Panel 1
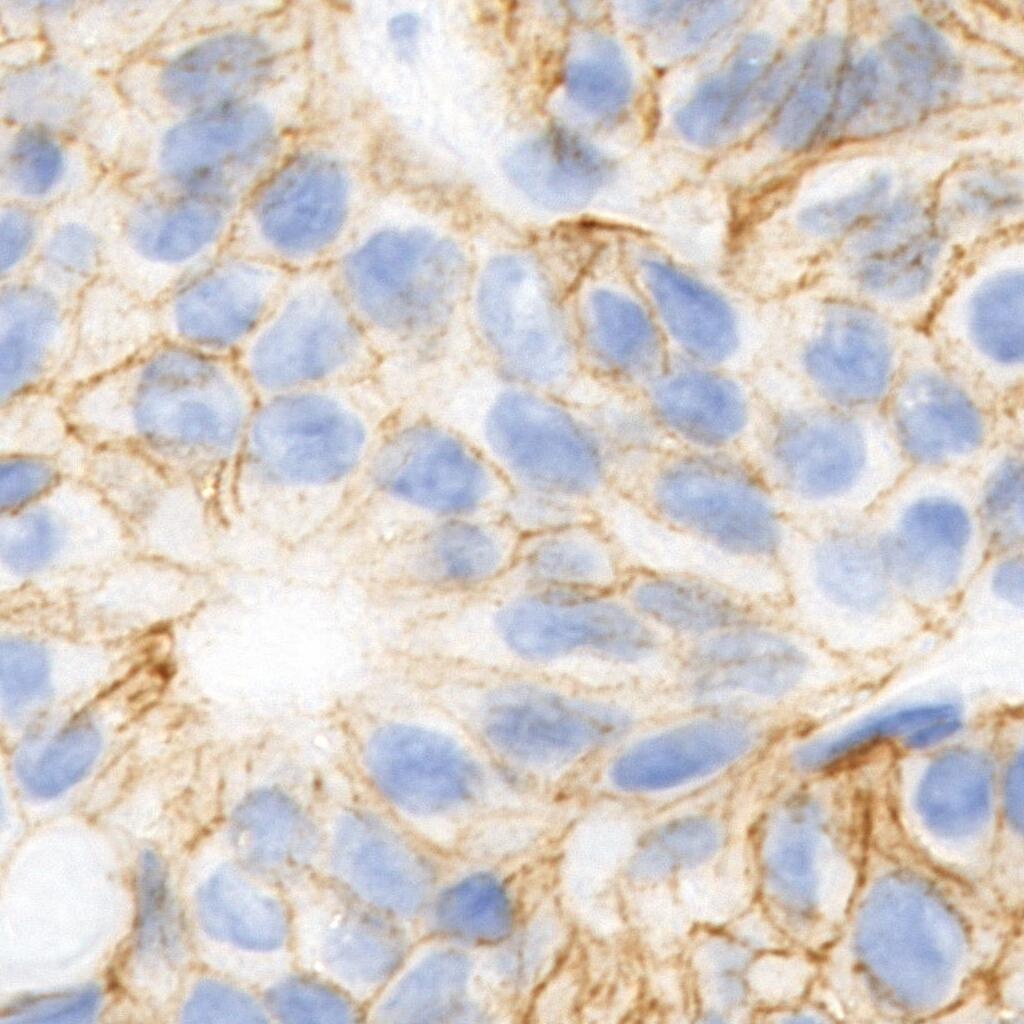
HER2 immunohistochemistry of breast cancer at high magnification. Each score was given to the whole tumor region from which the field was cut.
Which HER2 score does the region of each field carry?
The region is equivocal for HER2 by immunohistochemistry (score 2+).
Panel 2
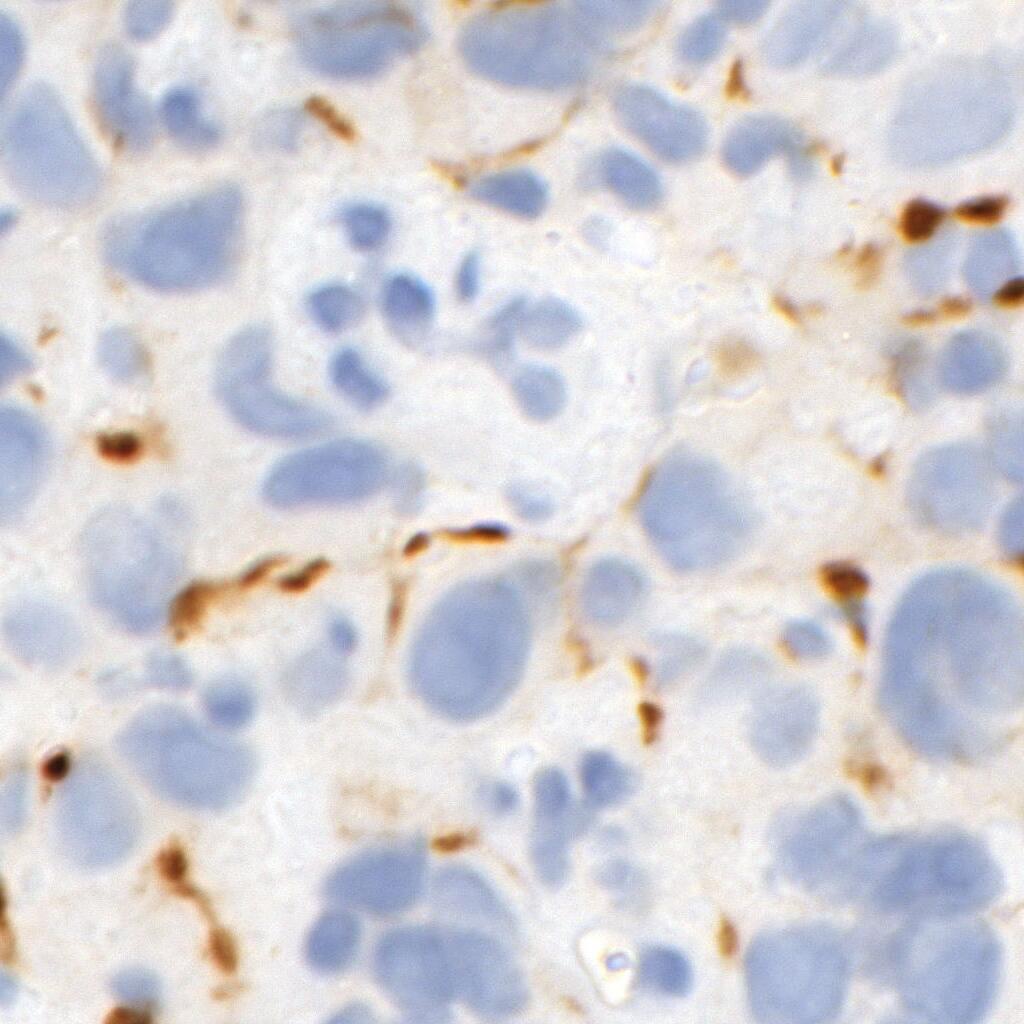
HER2 score of the region: 1+ (negative).
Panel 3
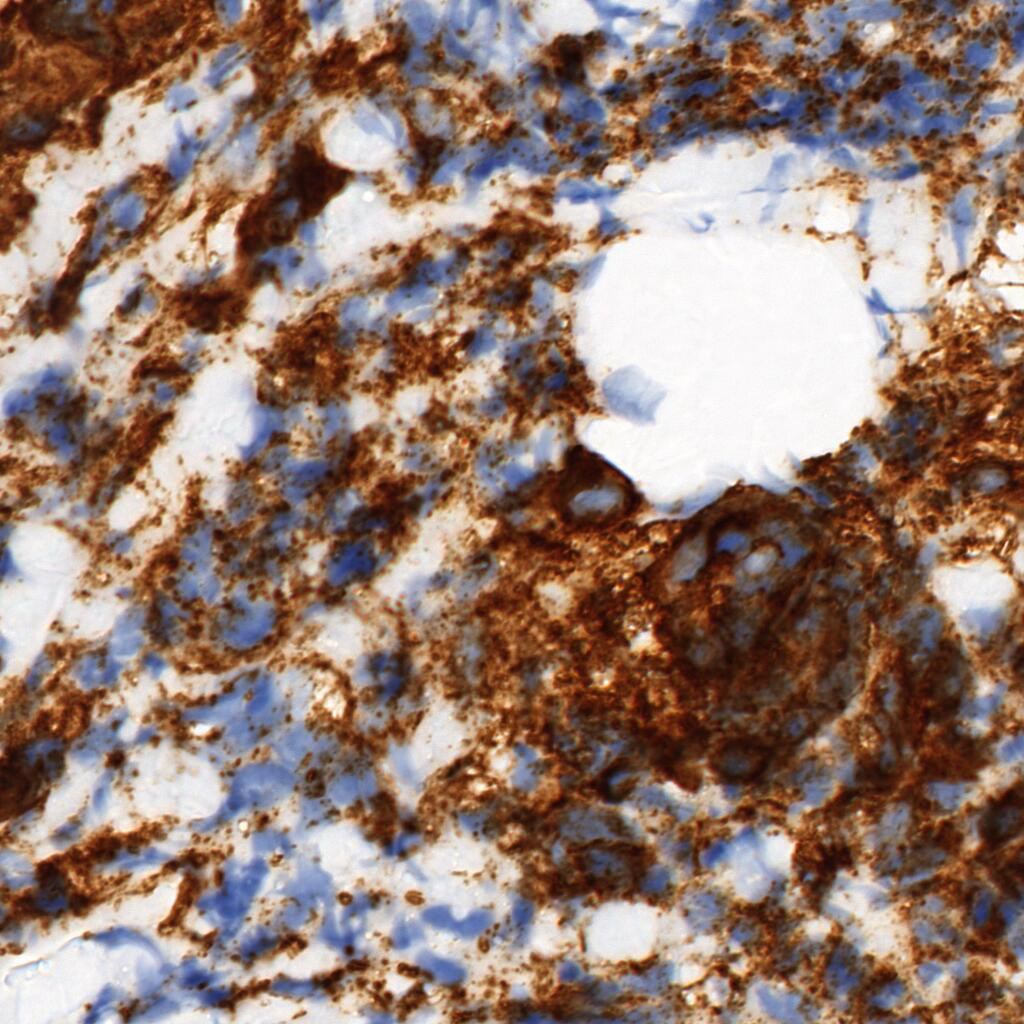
IHC score of the tumor region: 3+ (positive).